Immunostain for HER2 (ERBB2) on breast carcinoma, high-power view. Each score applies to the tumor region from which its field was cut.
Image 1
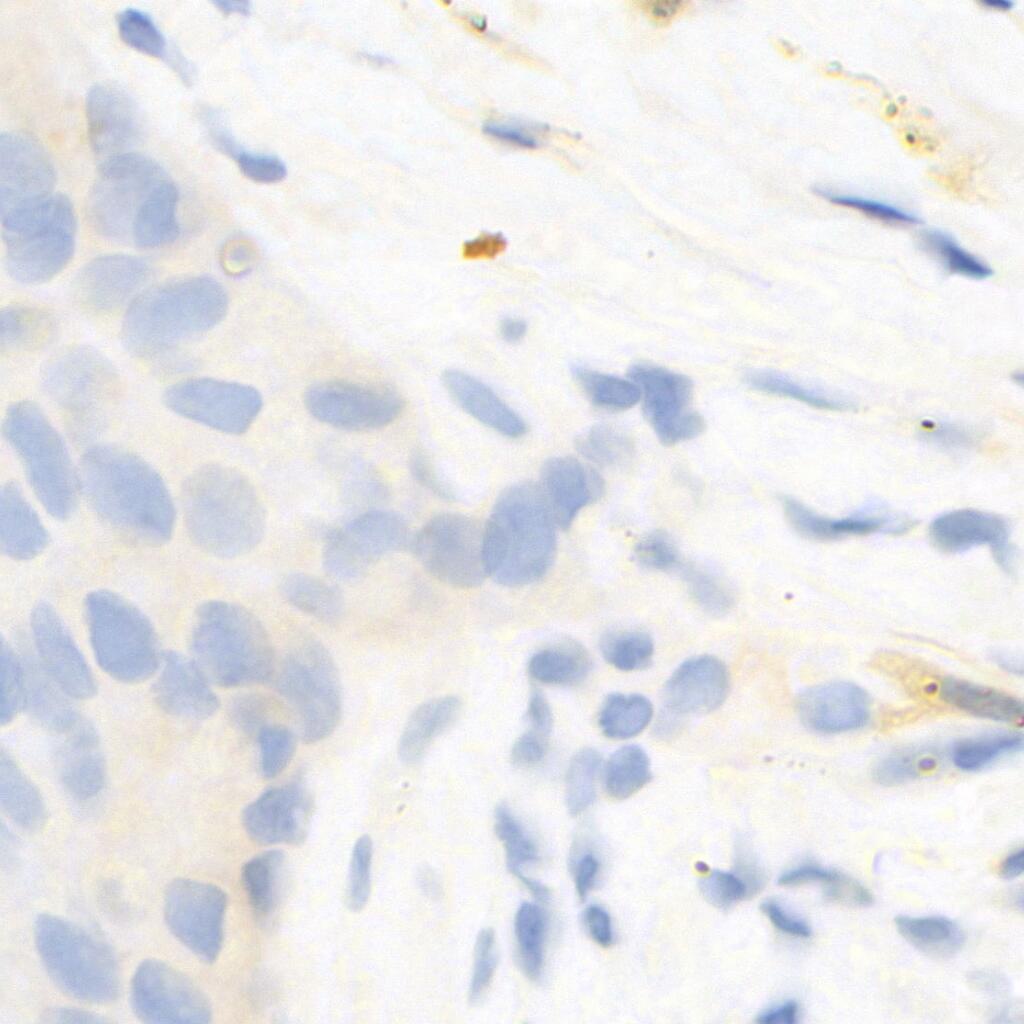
{"region_her2_ihc_score": "0", "interpretation": "negative"}
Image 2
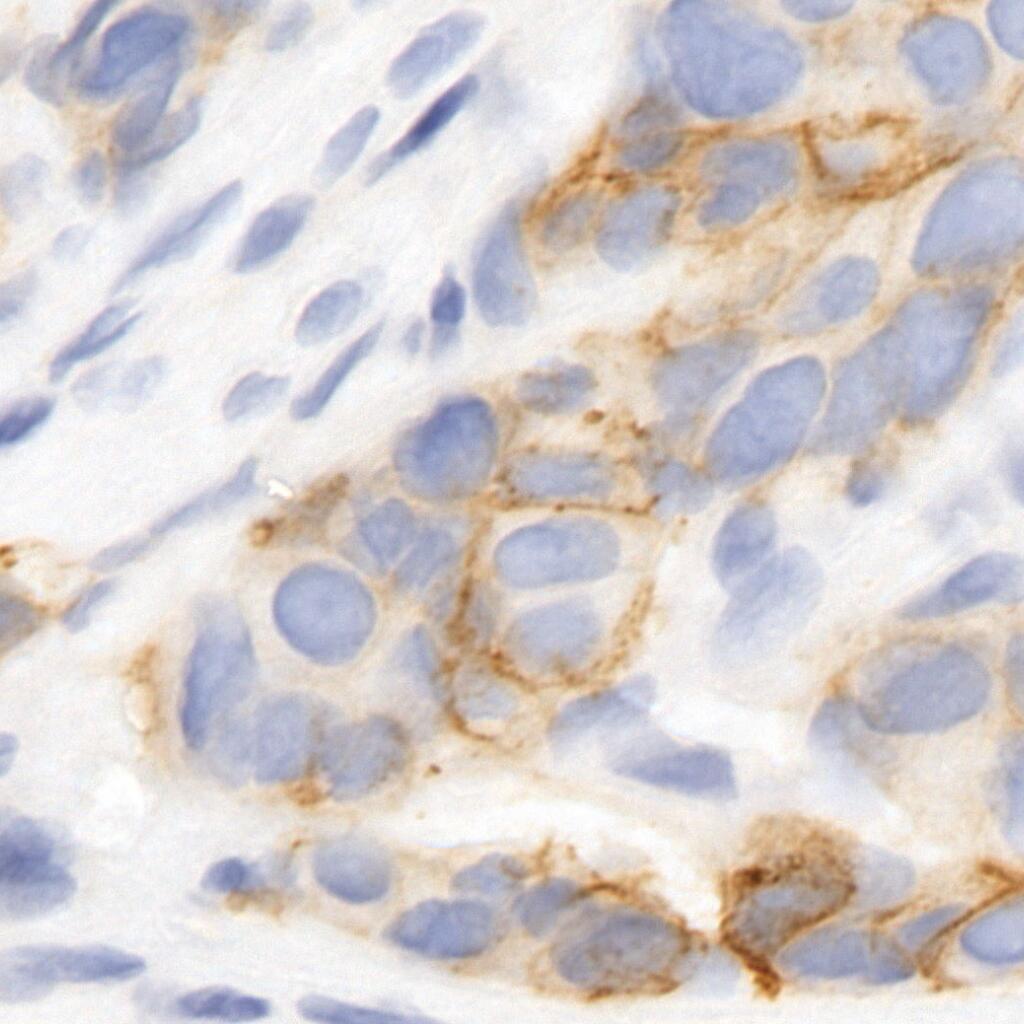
{"region_her2_ihc_score": "1+", "interpretation": "negative"}
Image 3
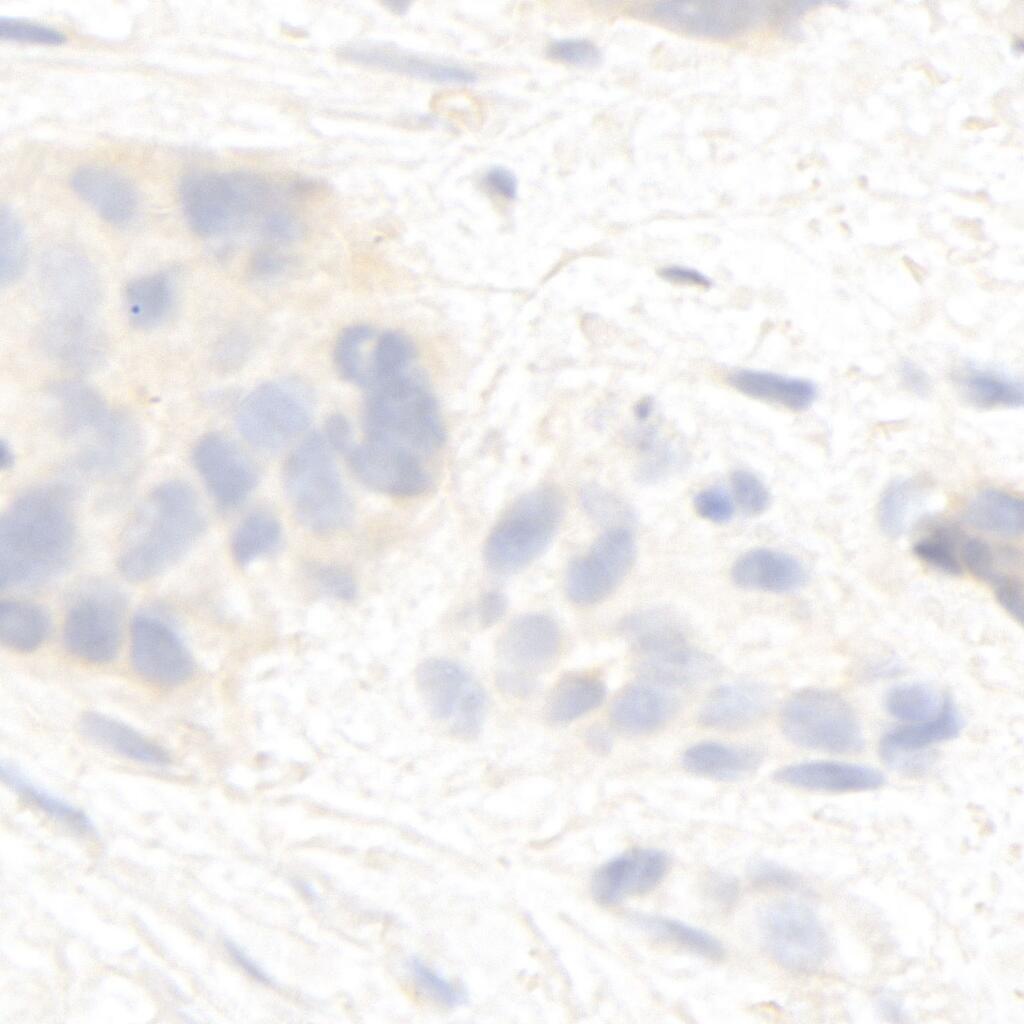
{"region_her2_ihc_score": "0", "interpretation": "negative"}